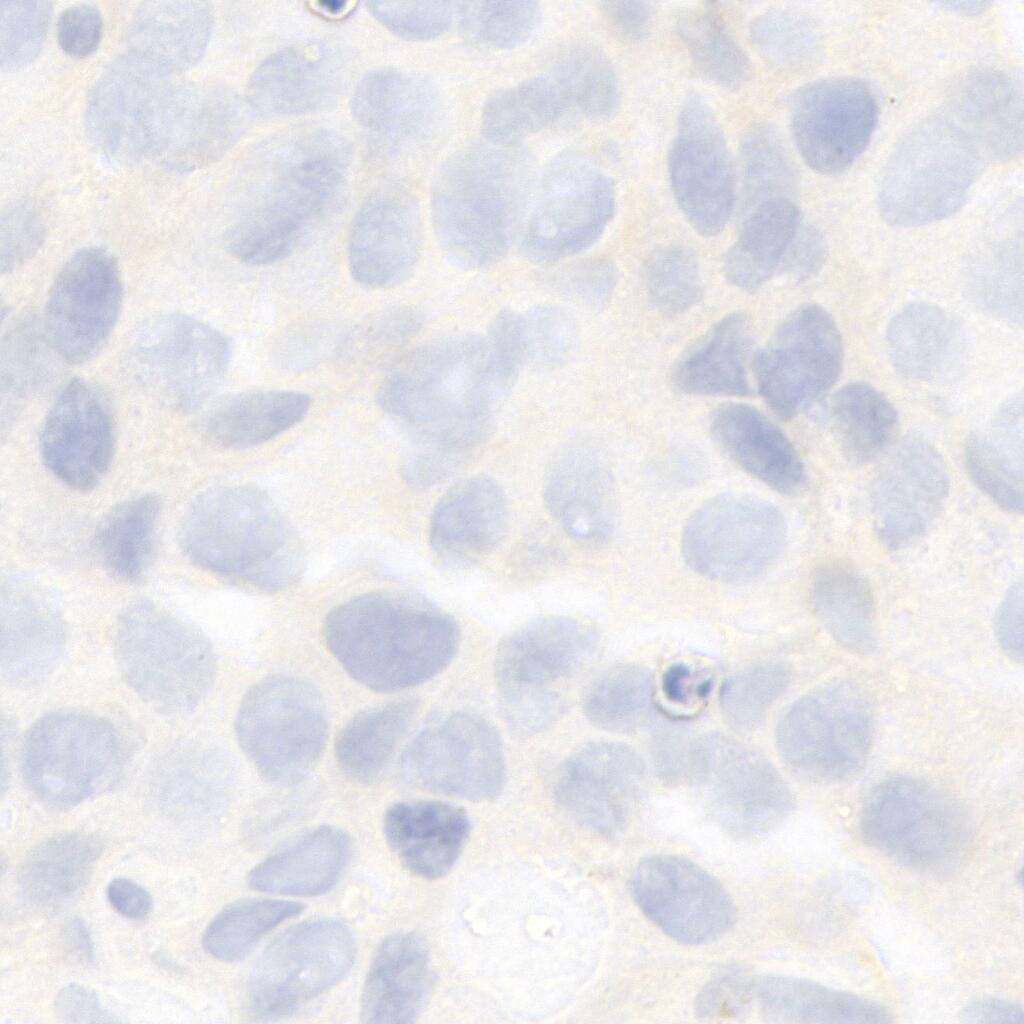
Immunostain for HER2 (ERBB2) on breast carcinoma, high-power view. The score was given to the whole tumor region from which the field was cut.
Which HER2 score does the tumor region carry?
The region scores 0, which is negative.